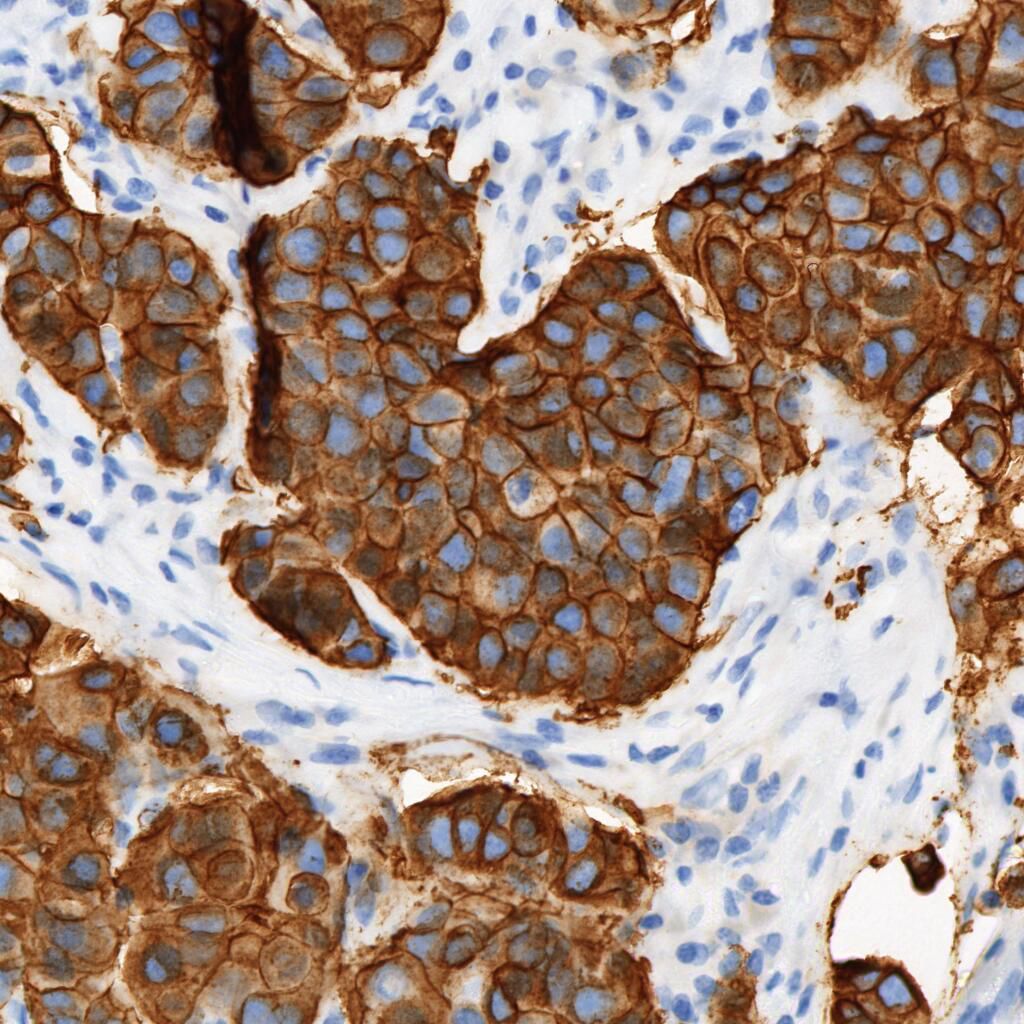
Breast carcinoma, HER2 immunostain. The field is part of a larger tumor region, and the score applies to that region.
{"region_her2_ihc_score": "3+", "interpretation": "positive"}